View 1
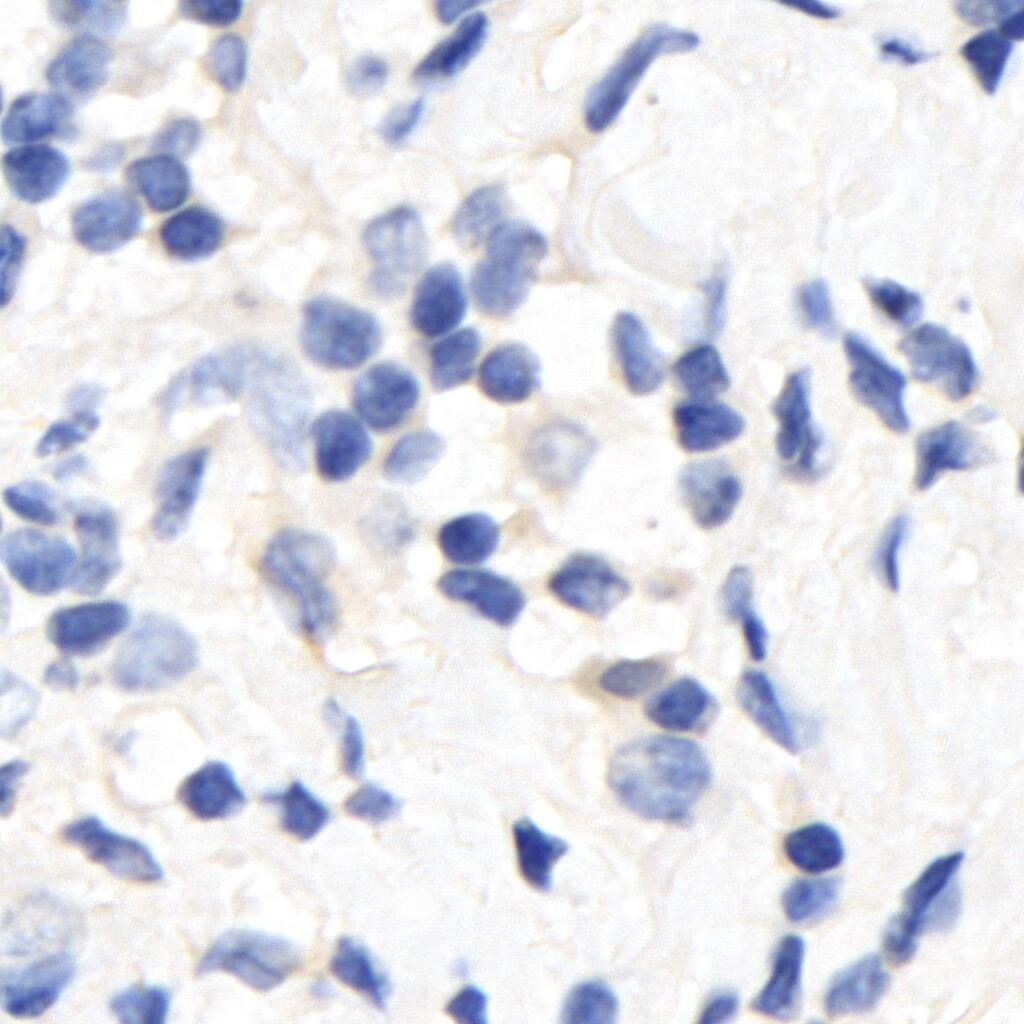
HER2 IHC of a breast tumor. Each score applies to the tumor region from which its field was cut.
HER2 score of the region: 0 (negative).
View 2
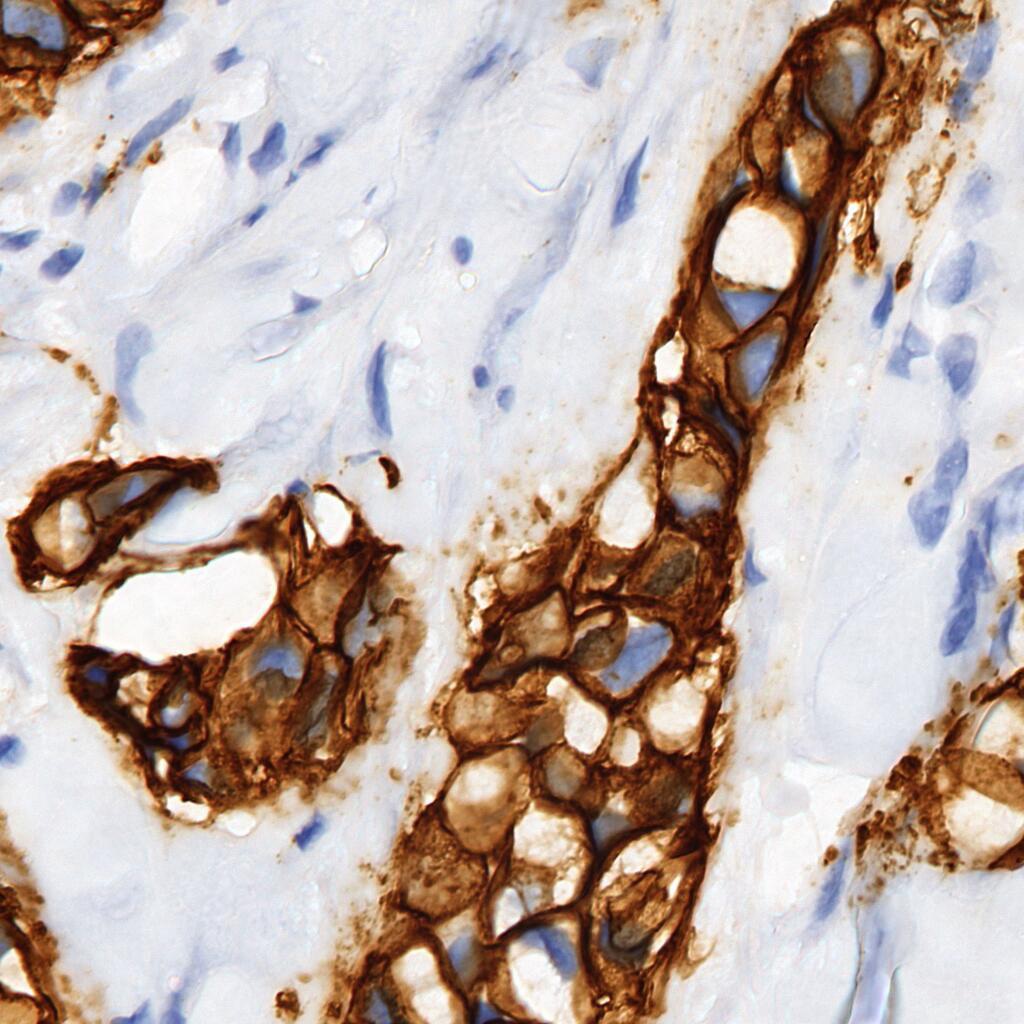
The region scores 3+, which is positive.
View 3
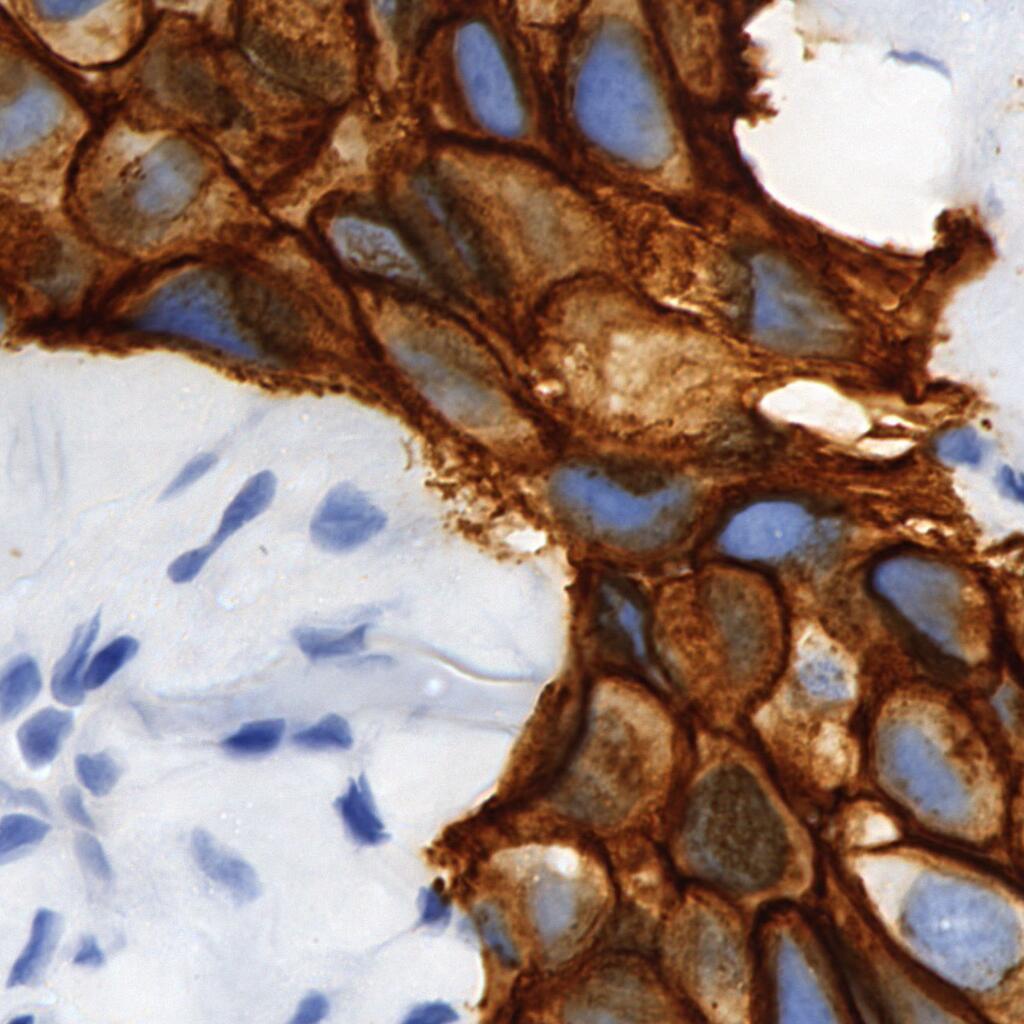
The region scores 3+, a score defined as strong, complete circumferential membrane staining in more than 10% of tumor cells. The result is positive.